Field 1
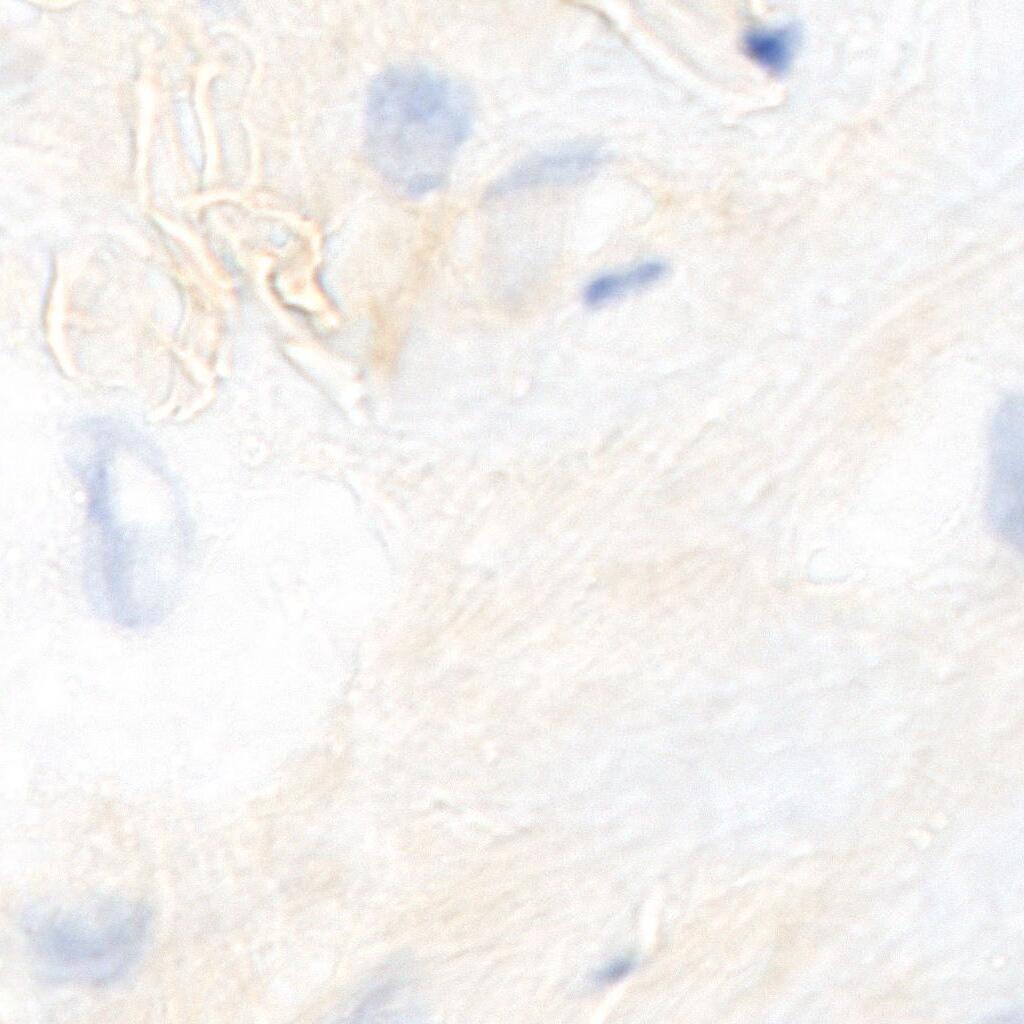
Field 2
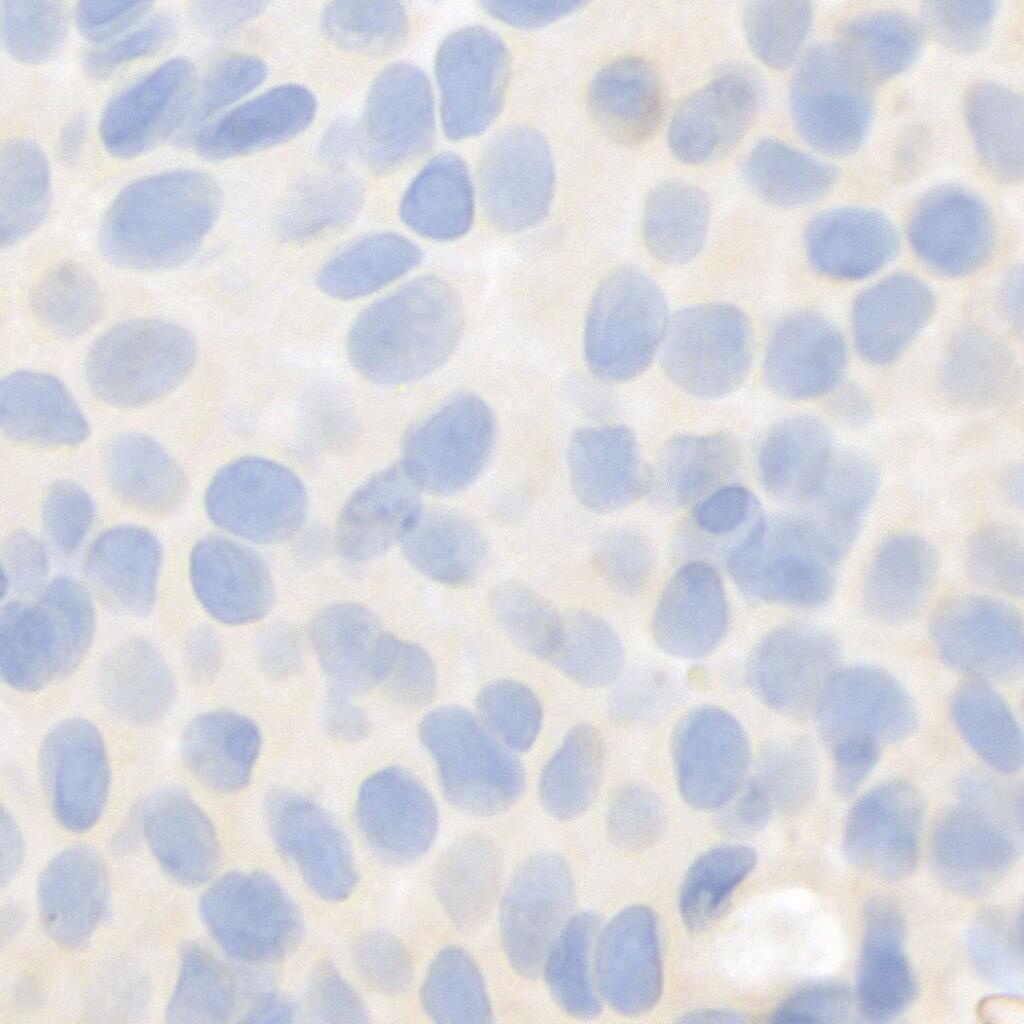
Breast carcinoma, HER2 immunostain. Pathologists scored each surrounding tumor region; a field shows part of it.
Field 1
Region's HER2 IHC score: 0 (negative). A patient's HER2 score is read over the whole tumor, not one field.
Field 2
The region is negative for HER2 by immunohistochemistry (score 0).